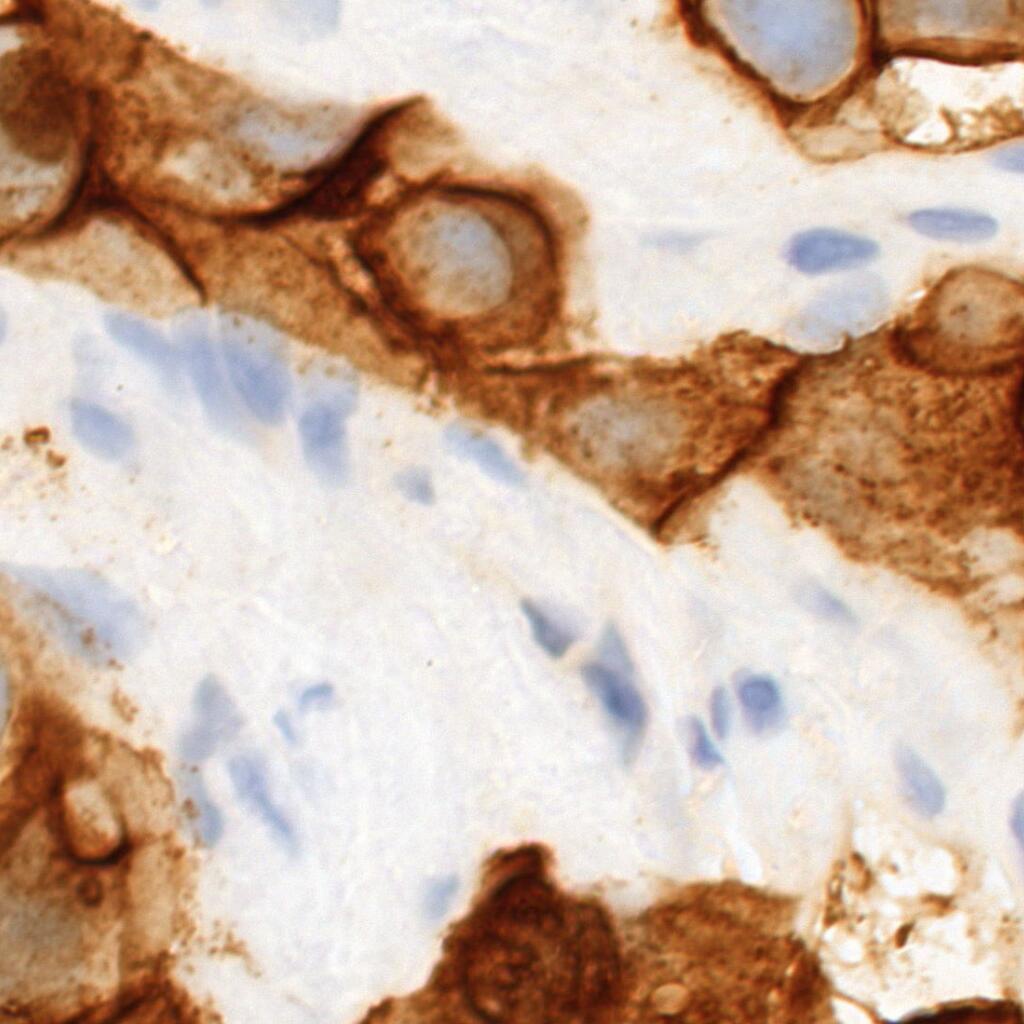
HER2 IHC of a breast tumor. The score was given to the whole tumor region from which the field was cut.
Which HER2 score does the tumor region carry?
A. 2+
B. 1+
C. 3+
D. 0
C. 3+